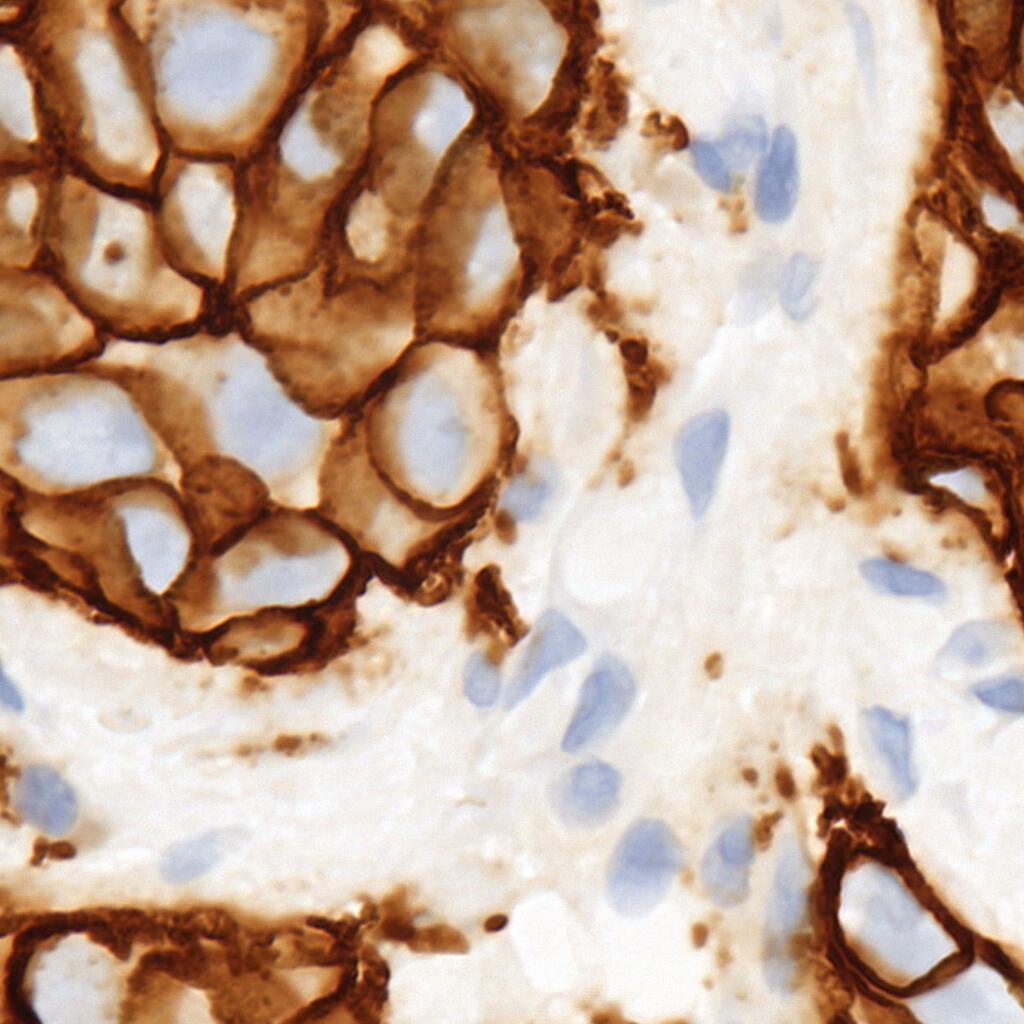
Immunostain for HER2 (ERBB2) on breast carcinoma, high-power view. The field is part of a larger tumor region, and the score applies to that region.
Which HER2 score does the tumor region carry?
The region scores 3+, a score defined as strong, complete circumferential membrane staining in more than 10% of tumor cells. The result is positive.